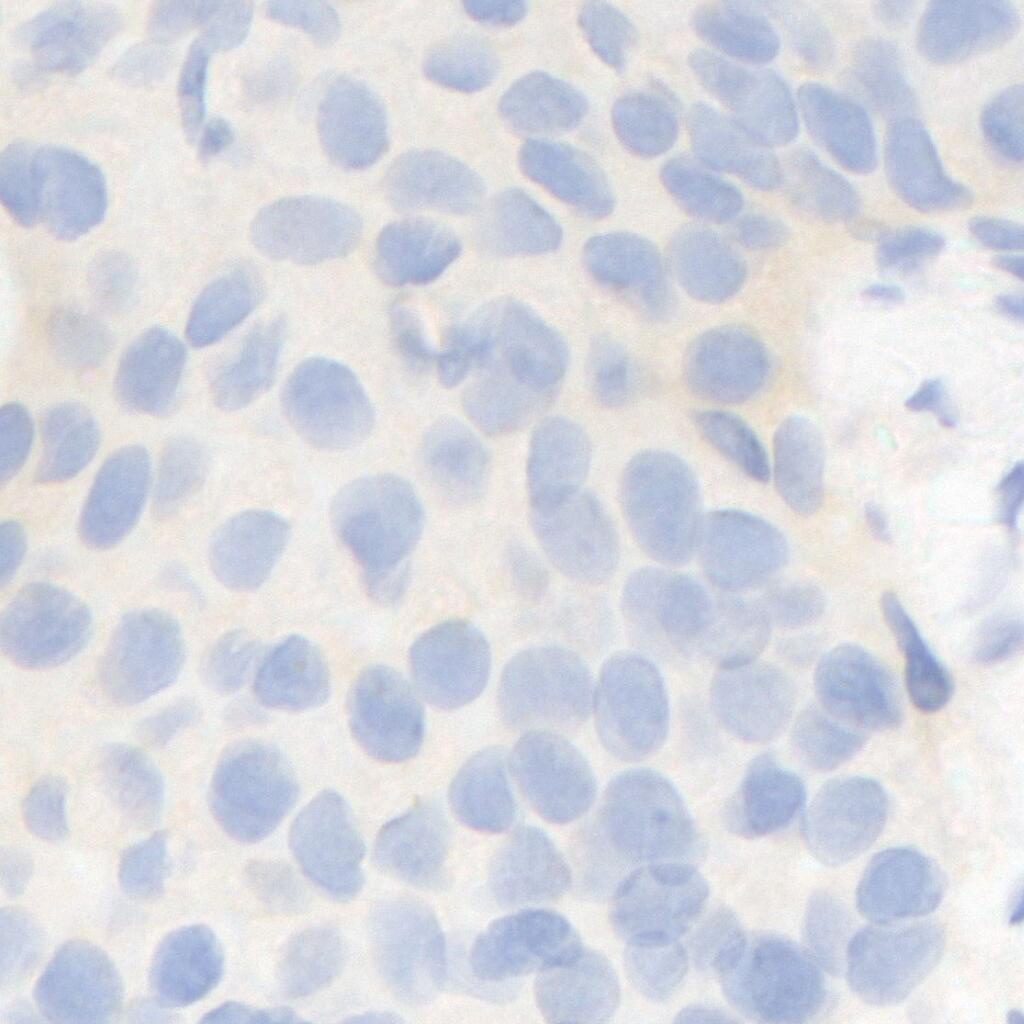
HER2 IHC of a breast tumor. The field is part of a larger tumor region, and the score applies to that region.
HER2 score of the region: 0
Interpretation: negative